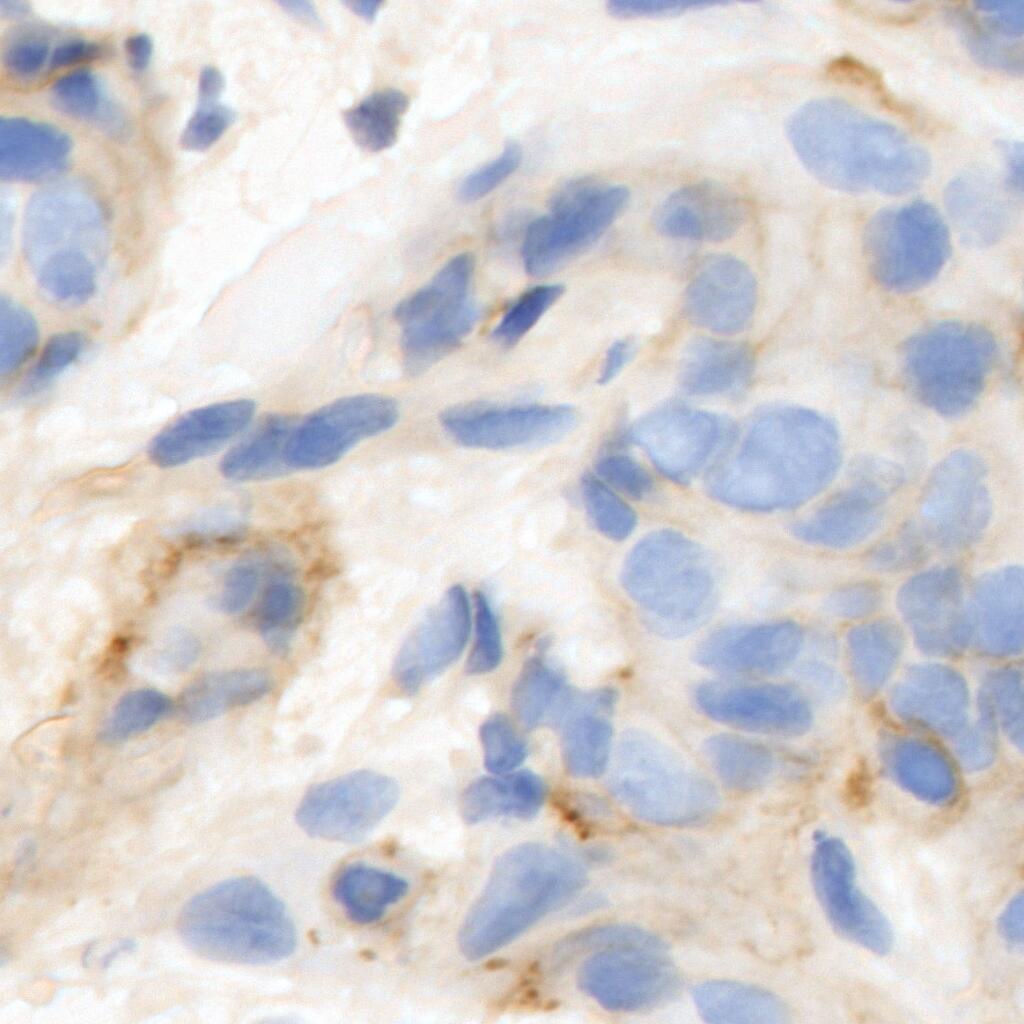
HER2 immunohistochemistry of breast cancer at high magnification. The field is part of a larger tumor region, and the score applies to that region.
HER2 score of the region: 1+
Interpretation: negative